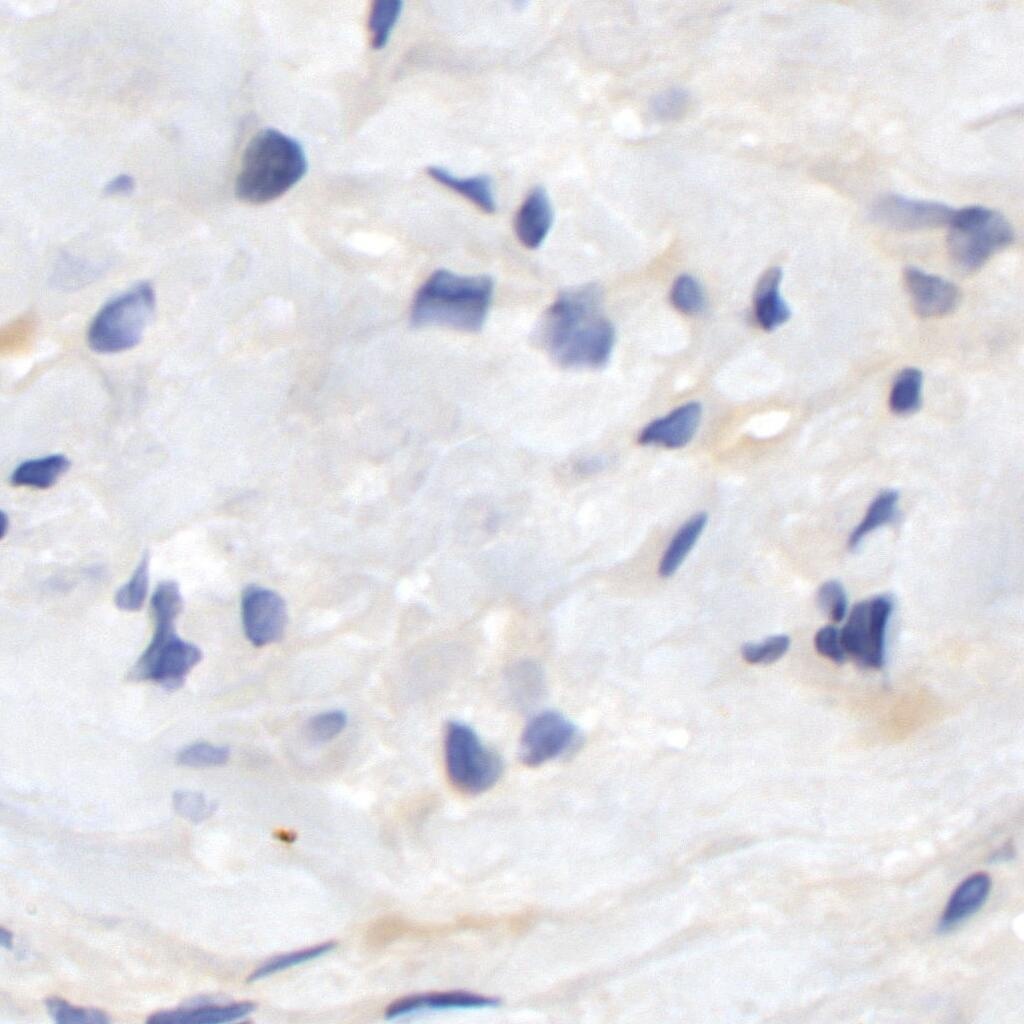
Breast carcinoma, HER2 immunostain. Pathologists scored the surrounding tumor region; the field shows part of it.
The region scores 0, which is negative.